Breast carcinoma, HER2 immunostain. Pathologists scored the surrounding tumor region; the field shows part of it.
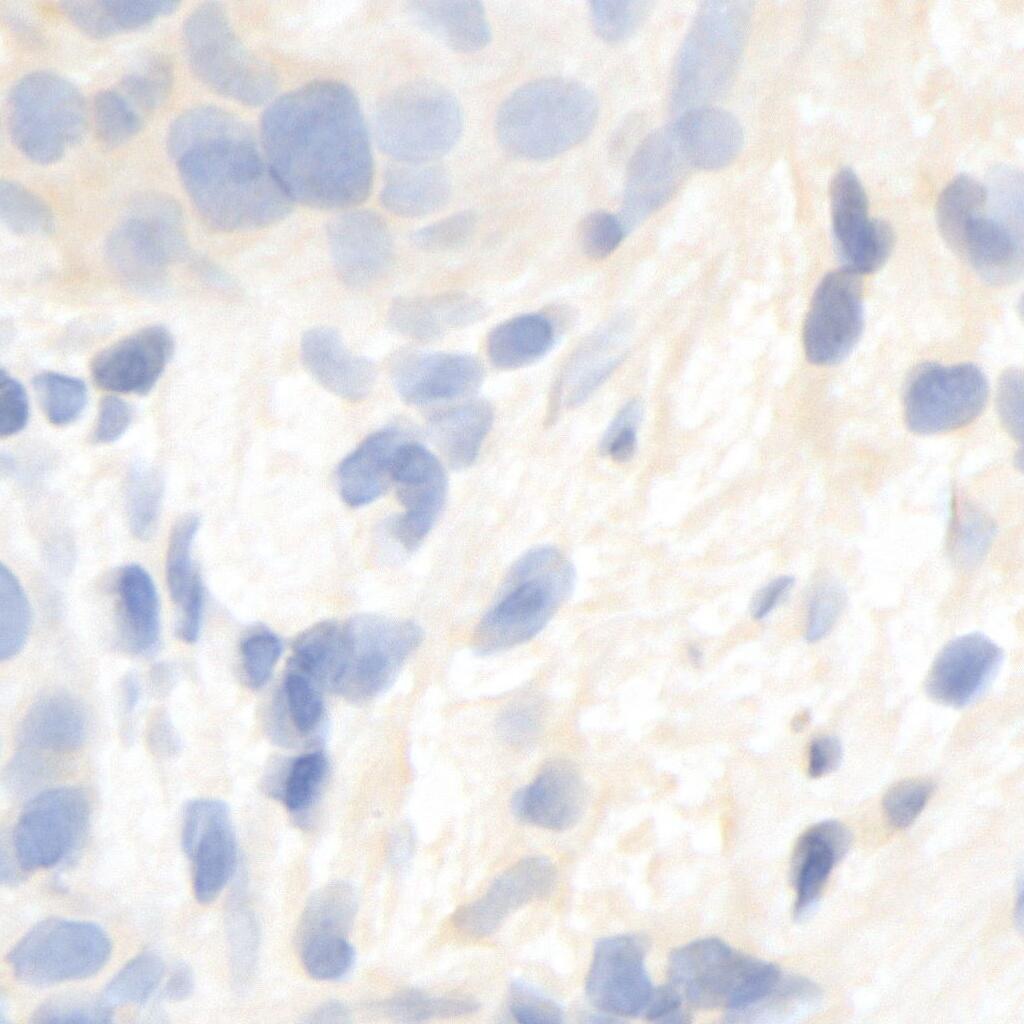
IHC score of the tumor region: 0
Interpretation: negative